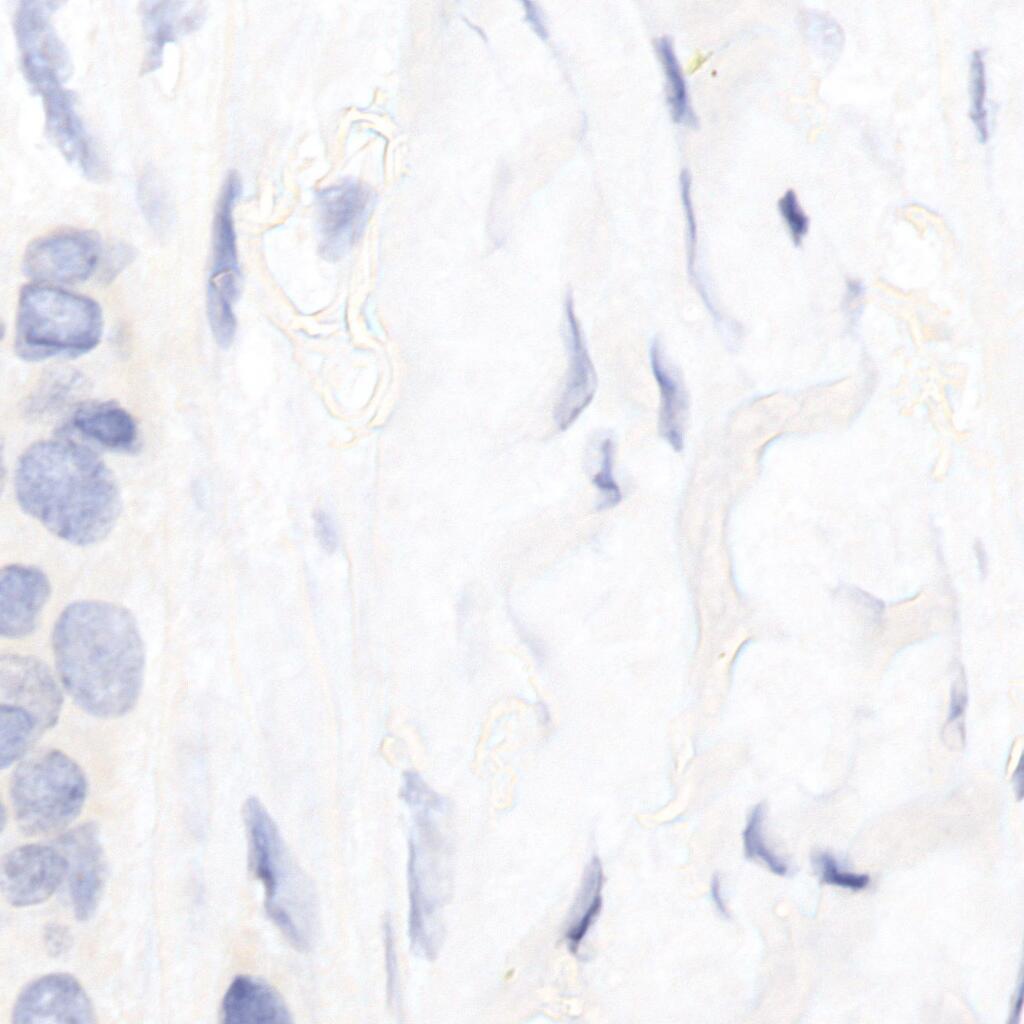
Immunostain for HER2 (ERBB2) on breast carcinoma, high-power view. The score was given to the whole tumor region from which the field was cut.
The region is negative for HER2 by immunohistochemistry (score 0).